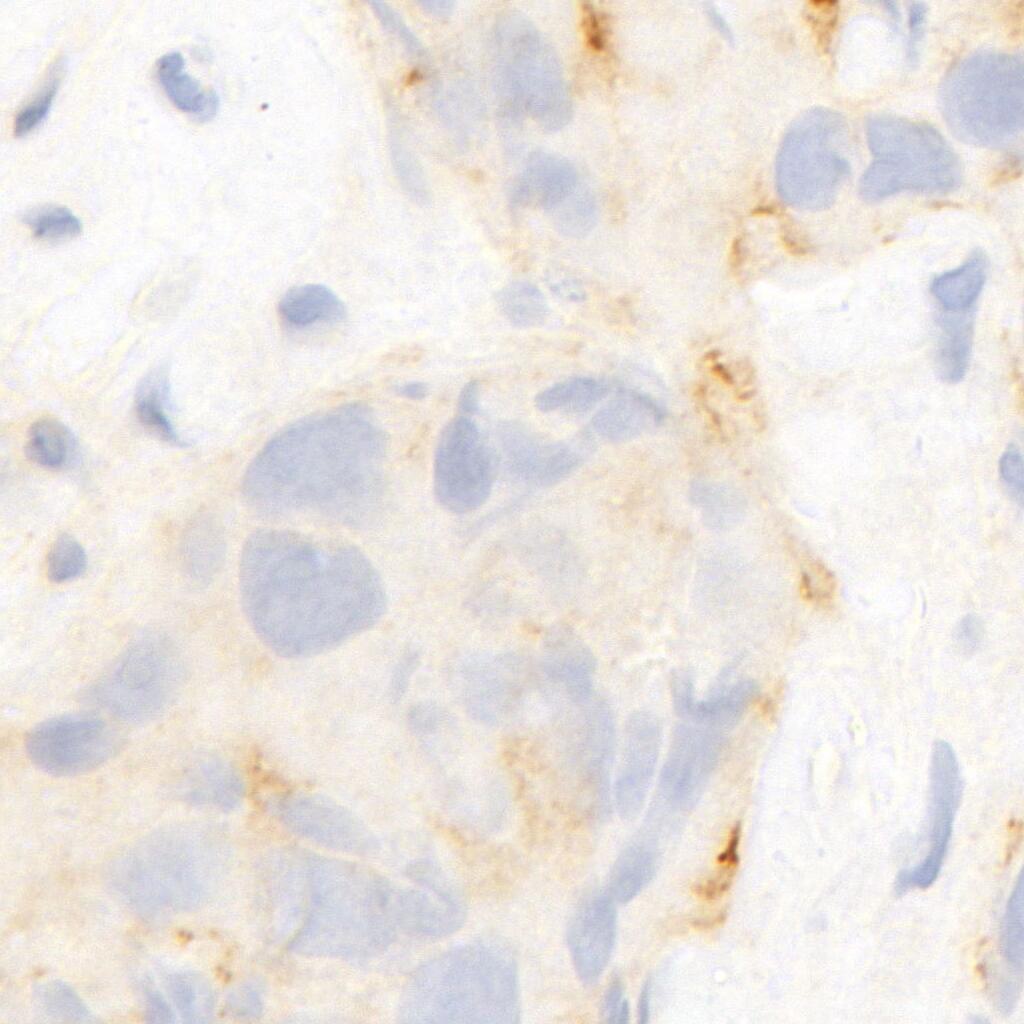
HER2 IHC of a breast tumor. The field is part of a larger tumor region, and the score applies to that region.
The region is negative for HER2 by immunohistochemistry (score 1+).